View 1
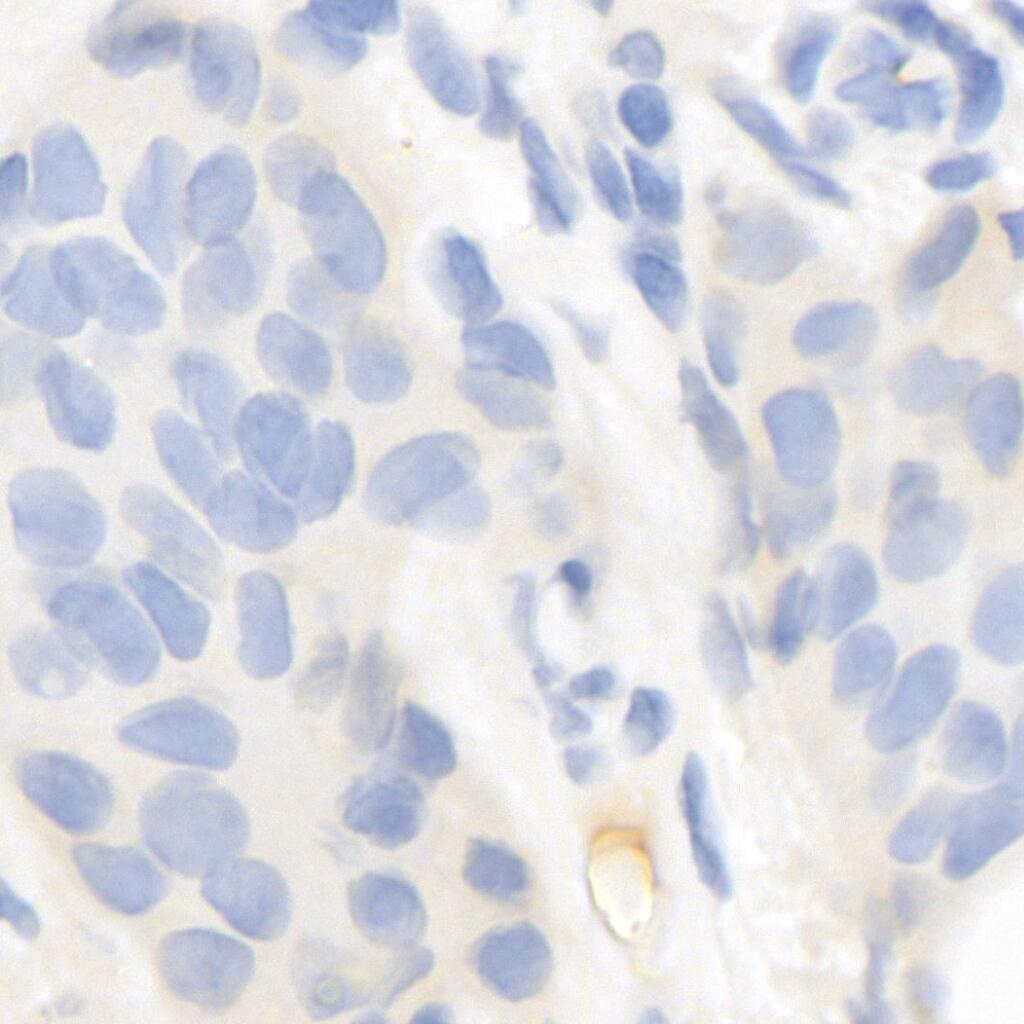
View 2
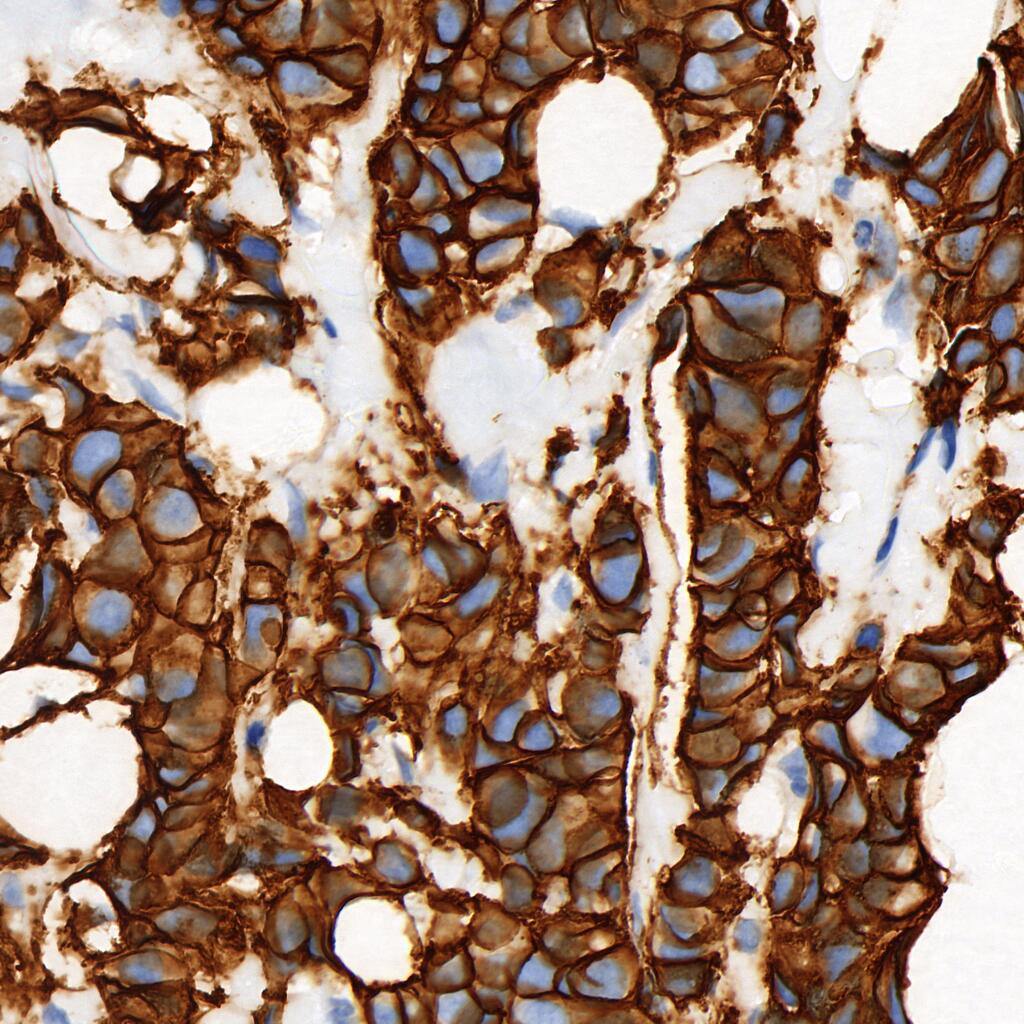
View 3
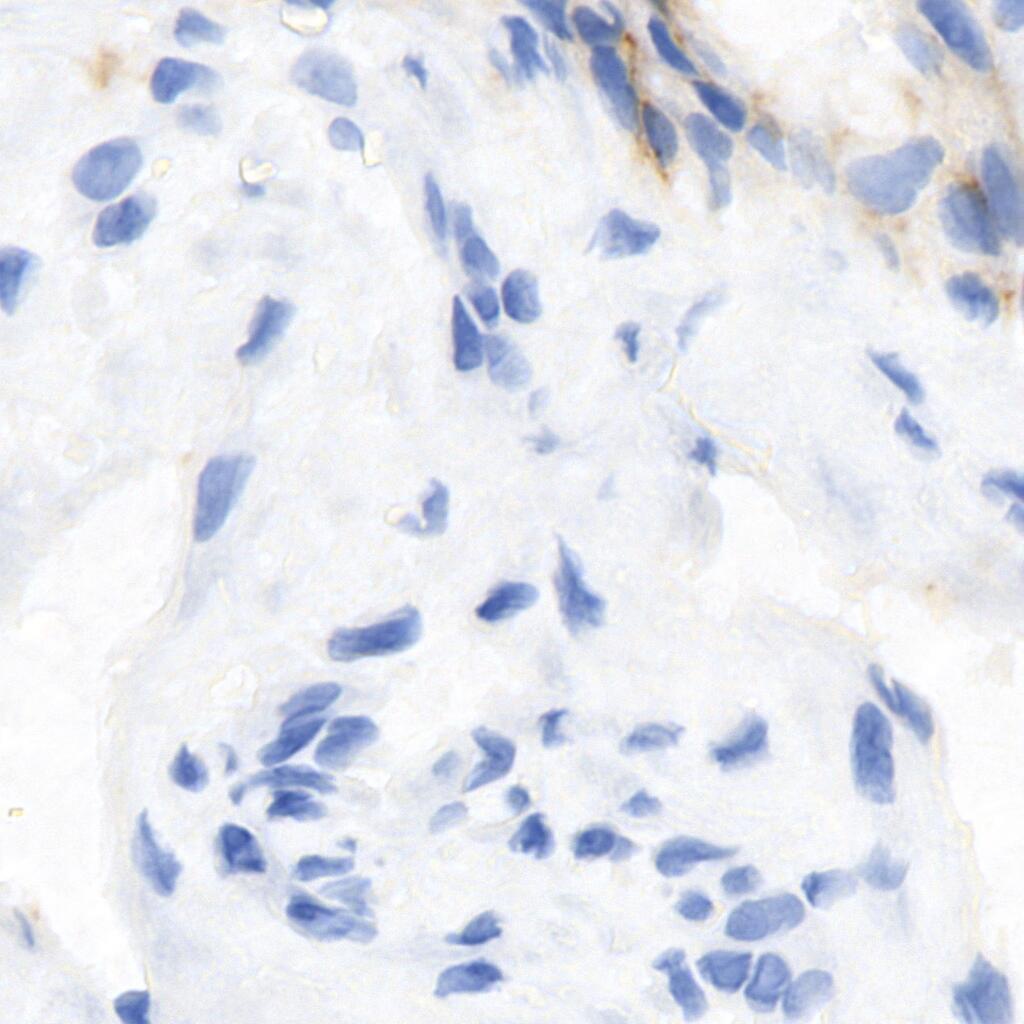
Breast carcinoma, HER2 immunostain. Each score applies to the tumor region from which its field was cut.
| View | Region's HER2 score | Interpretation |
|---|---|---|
| 1 | 0 | negative |
| 2 | 3+ | positive |
| 3 | 1+ | negative |